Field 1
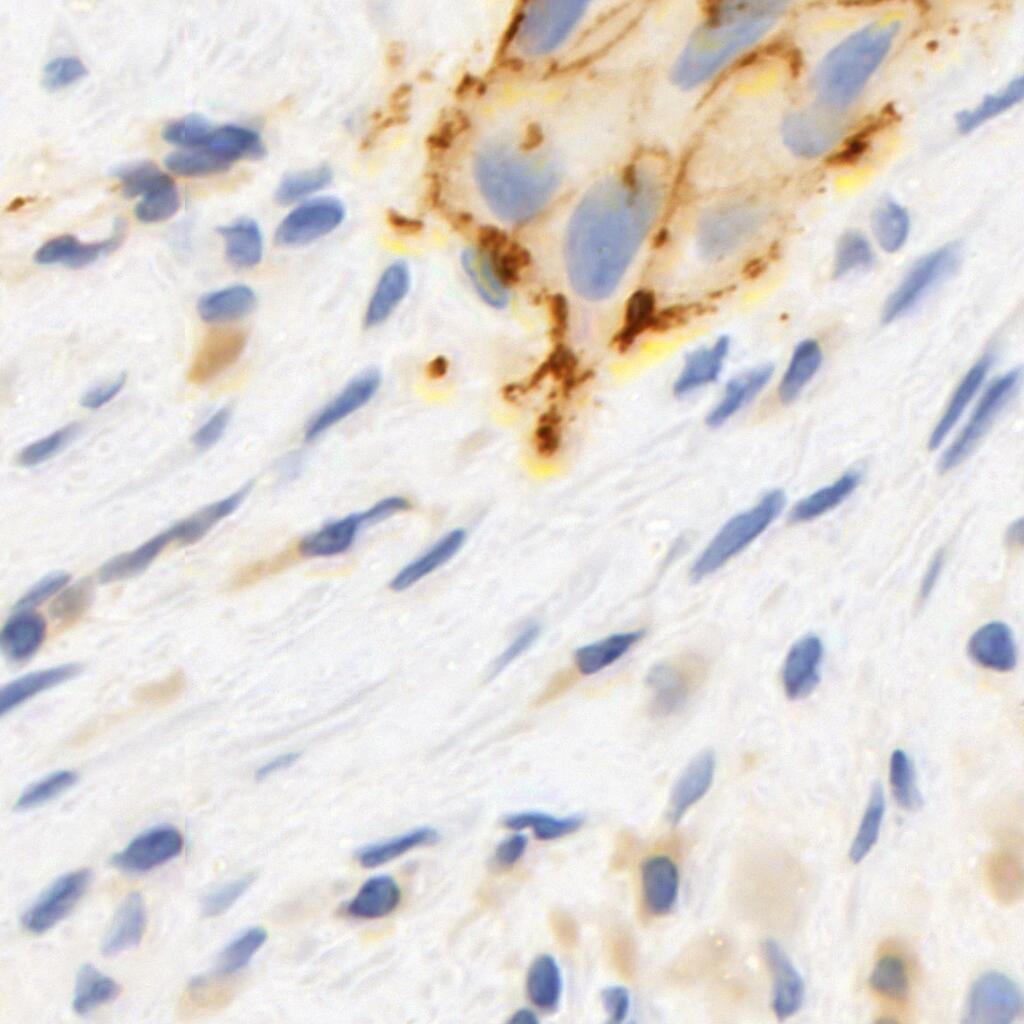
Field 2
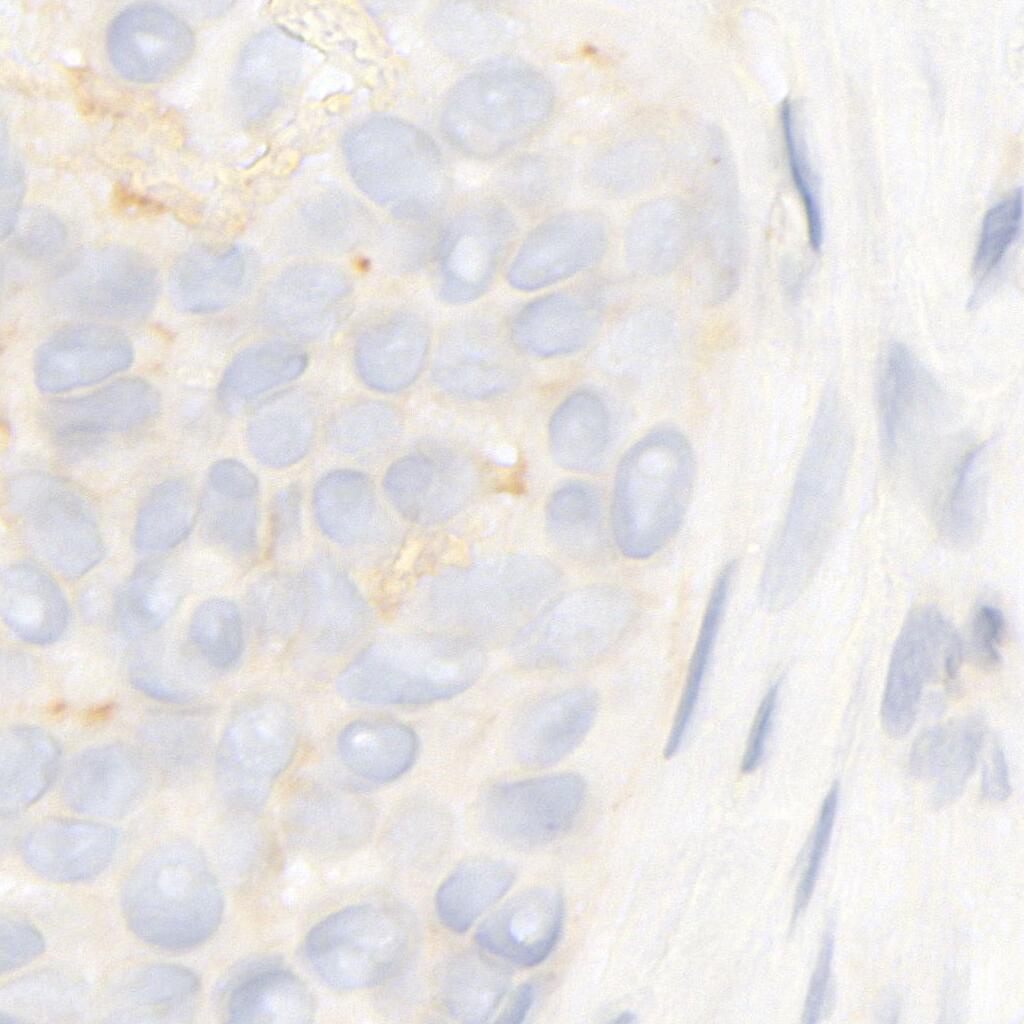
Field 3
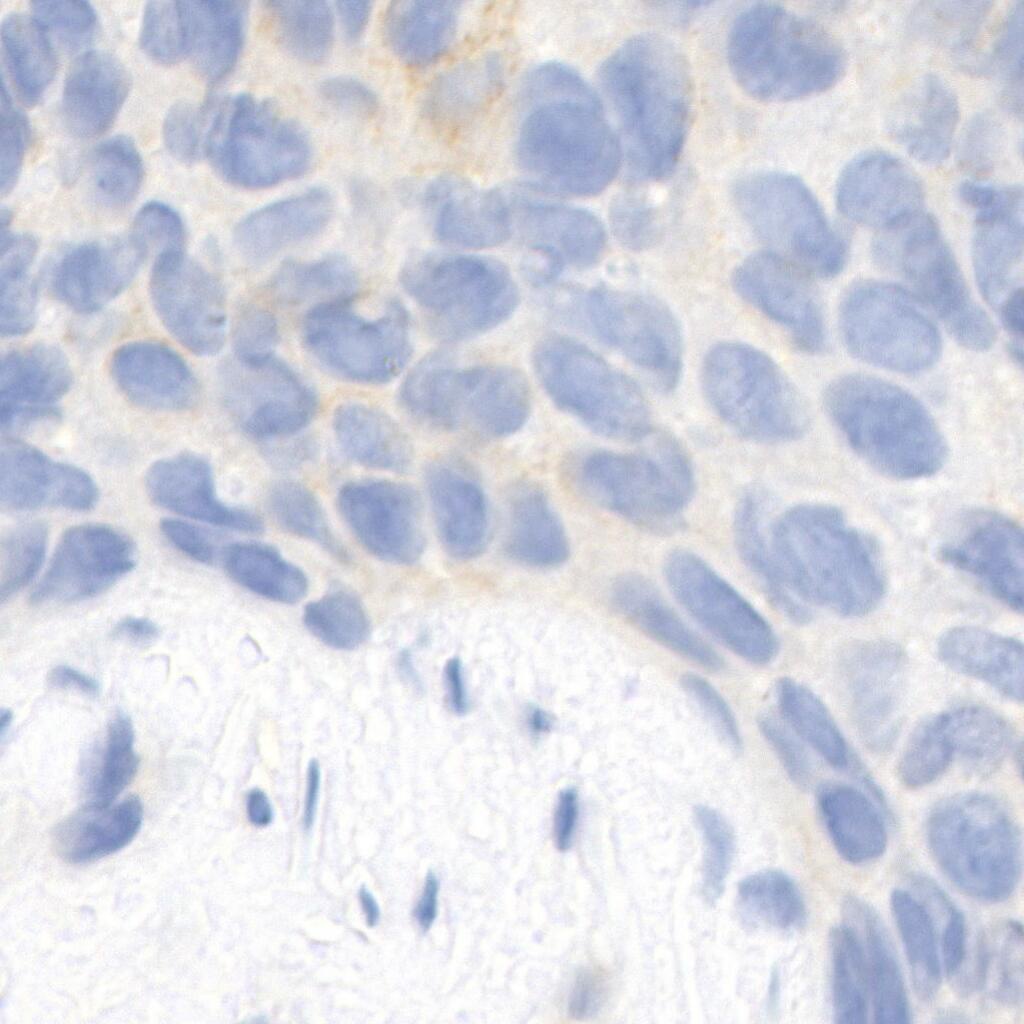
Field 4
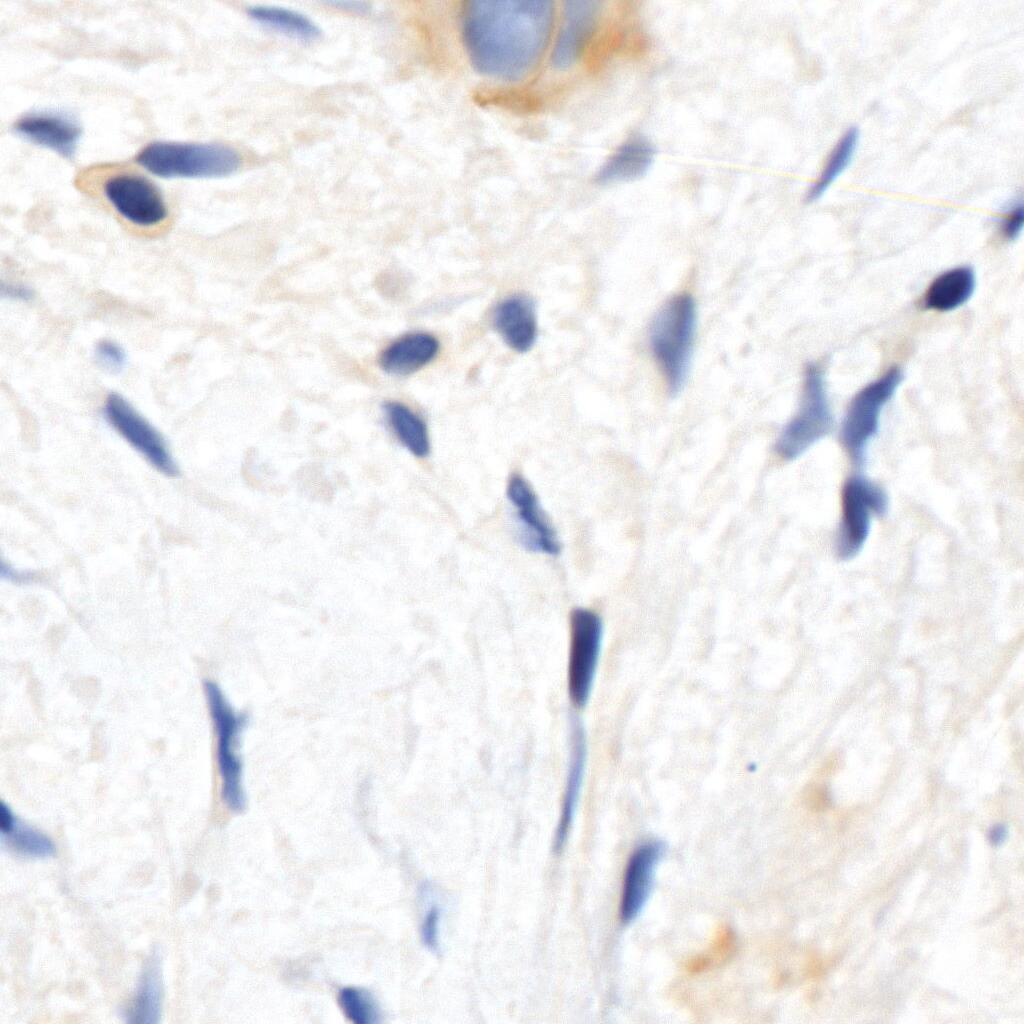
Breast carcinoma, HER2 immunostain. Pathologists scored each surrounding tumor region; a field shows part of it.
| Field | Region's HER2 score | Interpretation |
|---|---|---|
| 1 | 1+ | negative |
| 2 | 0 | negative |
| 3 | 0 | negative |
| 4 | 0 | negative |